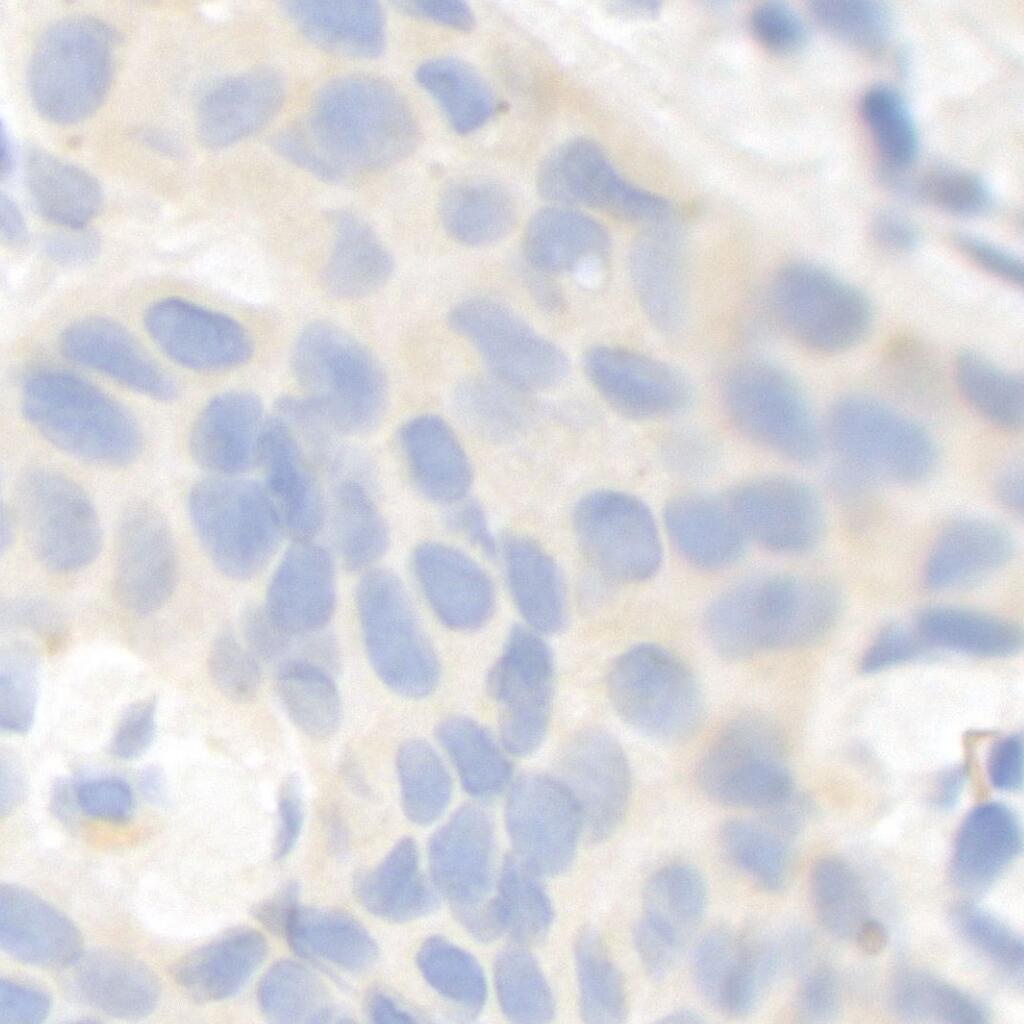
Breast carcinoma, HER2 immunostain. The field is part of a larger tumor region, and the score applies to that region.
HER2 score of the region: 0
Interpretation: negative